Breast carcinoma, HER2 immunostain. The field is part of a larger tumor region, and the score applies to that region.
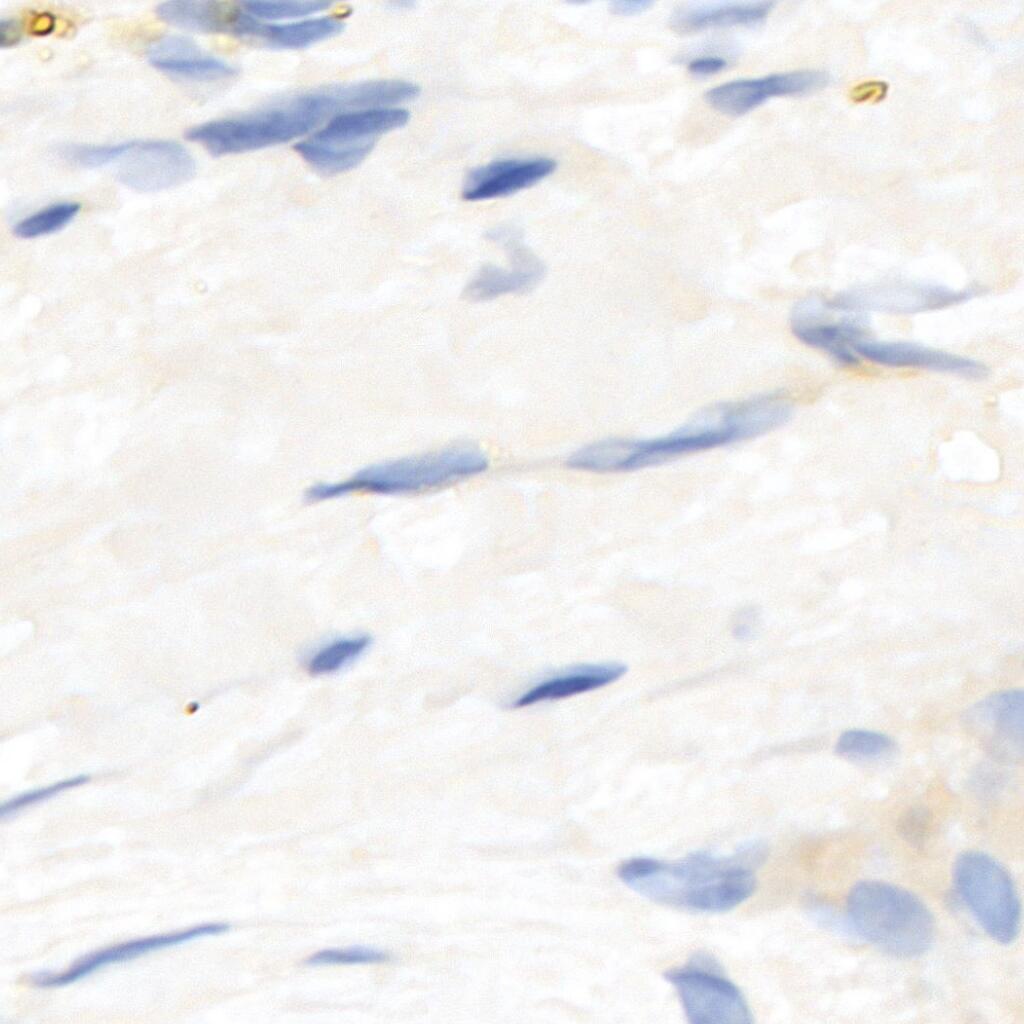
Region's HER2 IHC score: 0
Interpretation: negative